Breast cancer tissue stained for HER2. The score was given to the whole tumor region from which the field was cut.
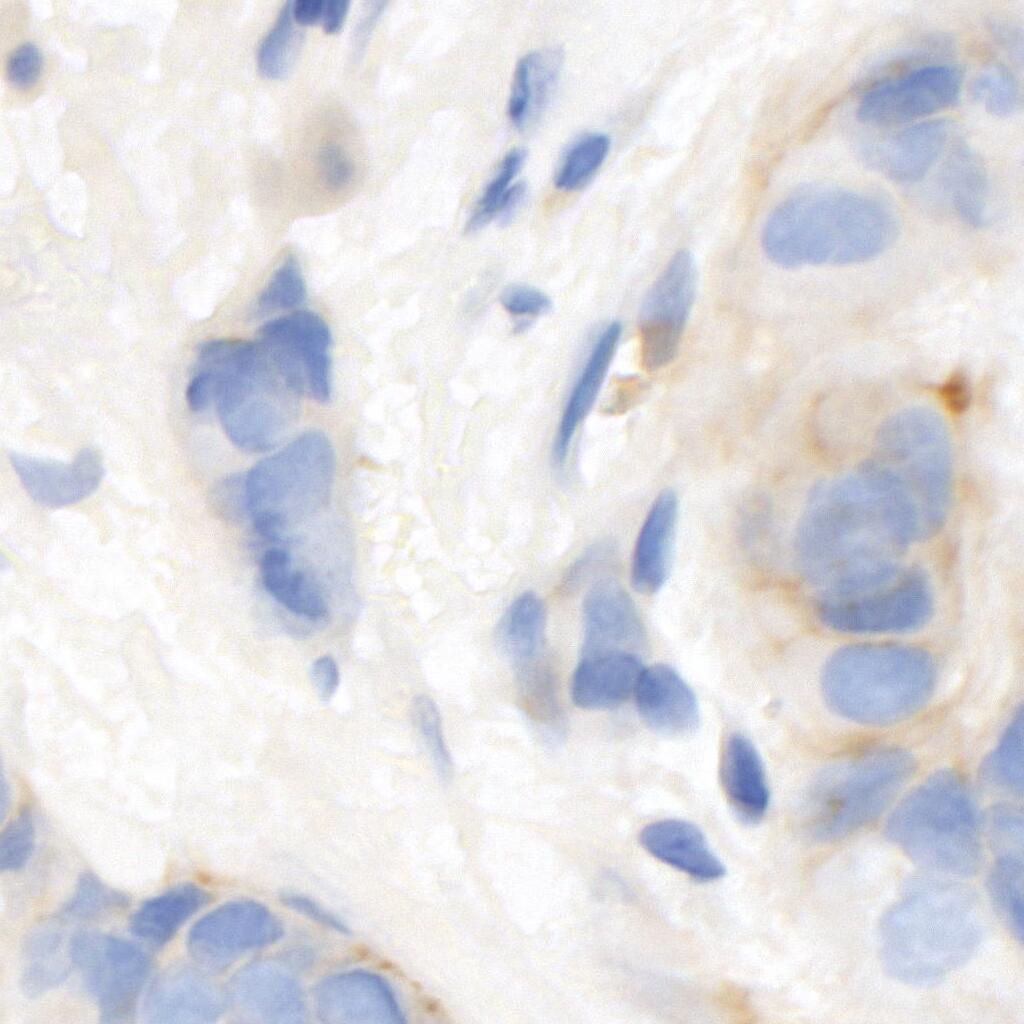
IHC score of the tumor region: 1+, negative.